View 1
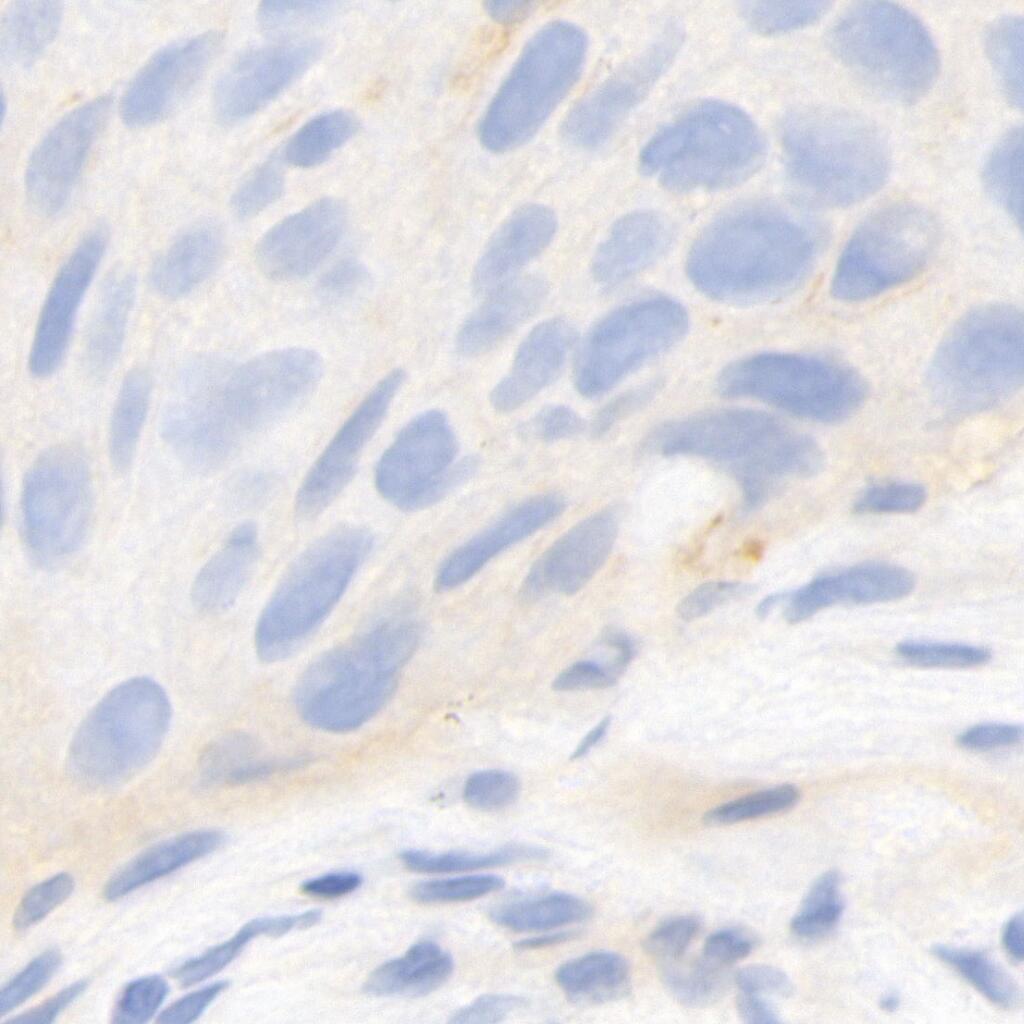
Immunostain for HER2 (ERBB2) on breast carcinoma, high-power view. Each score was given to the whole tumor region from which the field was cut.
IHC score of the tumor region: 0
Interpretation: negative
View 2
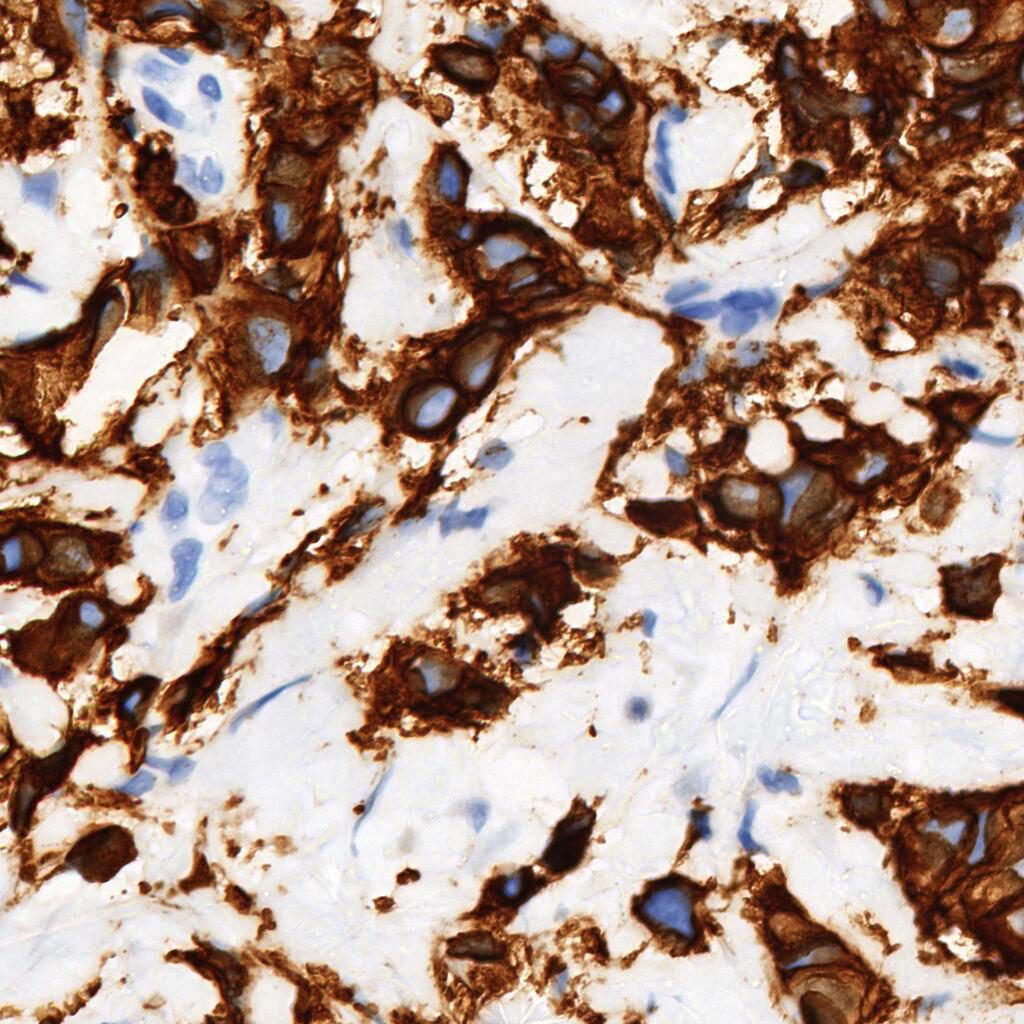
Region's HER2 IHC score: 3+
Interpretation: positive
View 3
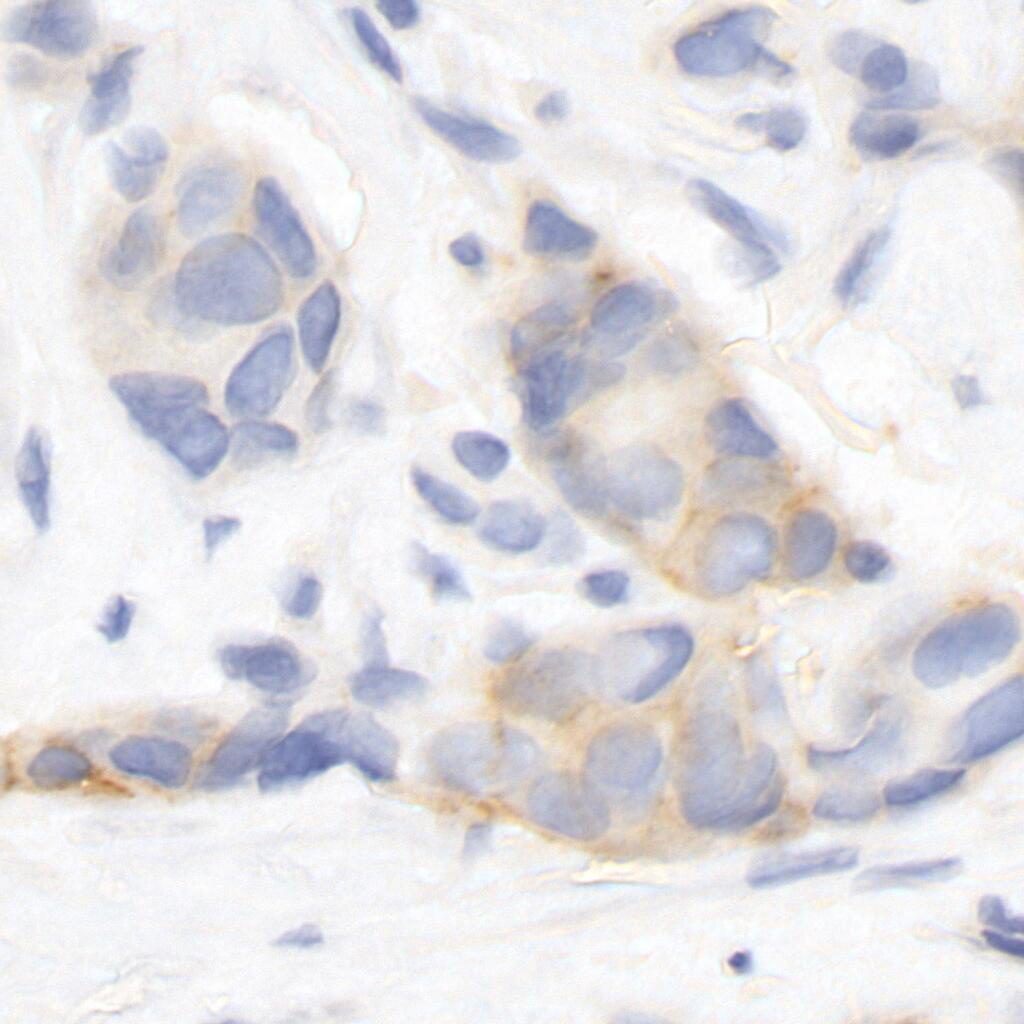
IHC score of the tumor region: 1+
Interpretation: negative